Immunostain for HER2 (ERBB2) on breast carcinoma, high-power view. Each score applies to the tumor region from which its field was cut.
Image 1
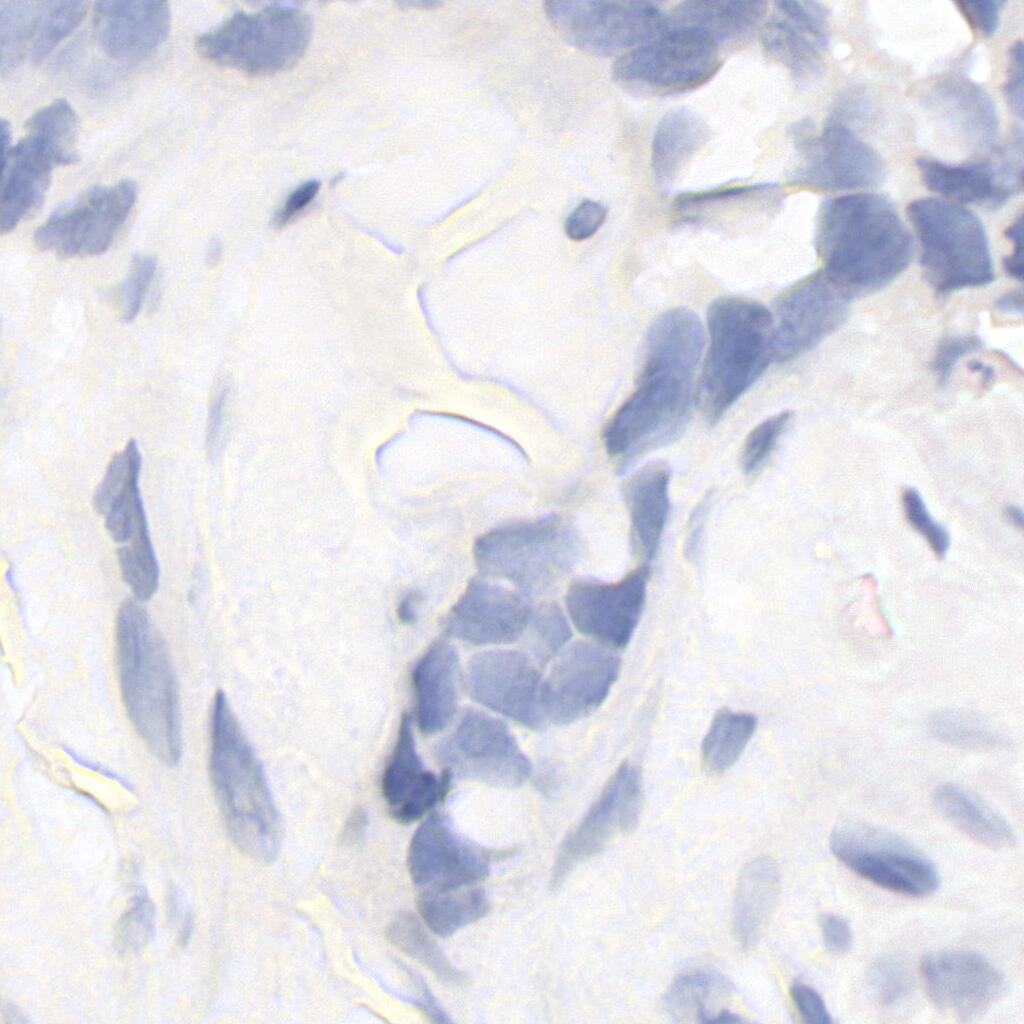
IHC score of the tumor region: 0 (negative).
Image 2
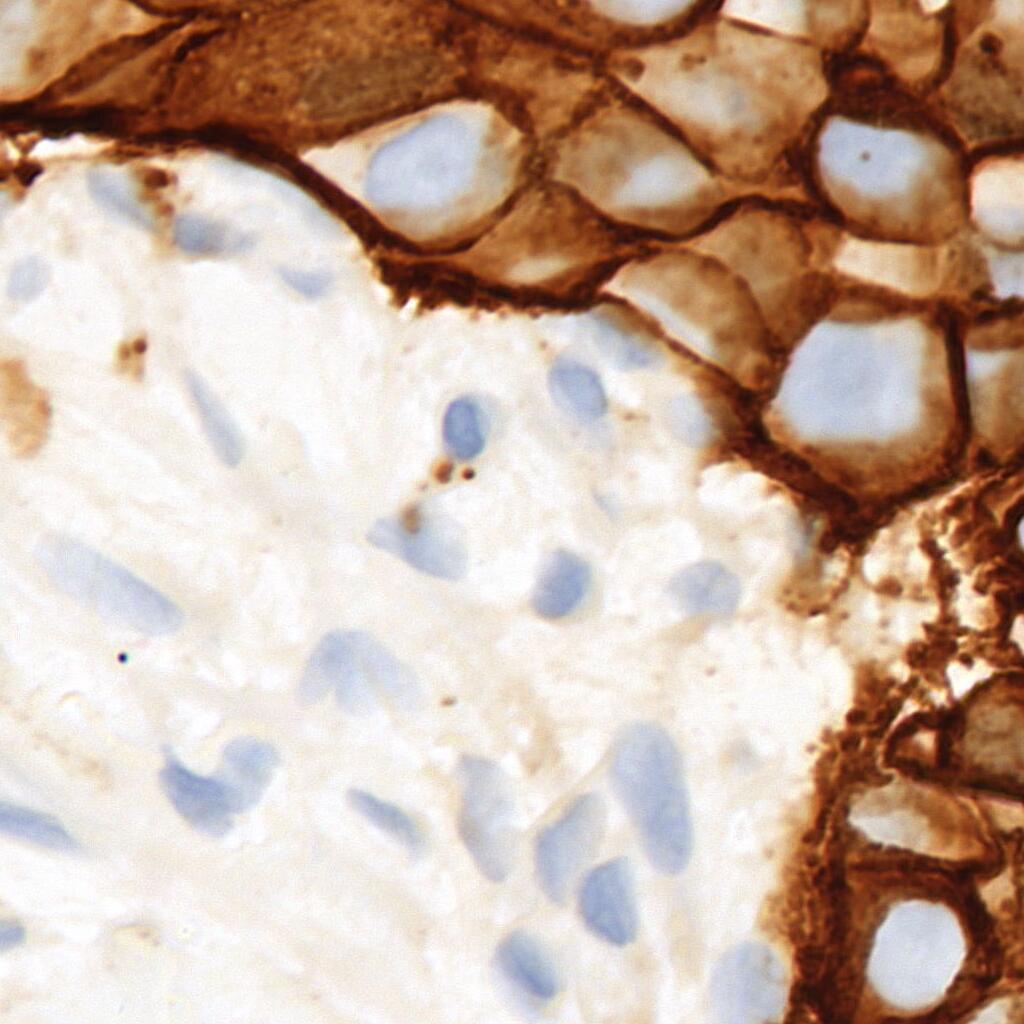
IHC score of the tumor region: 3+, positive. This score means intense, complete circumferential membrane staining in over 10% of tumor cells.
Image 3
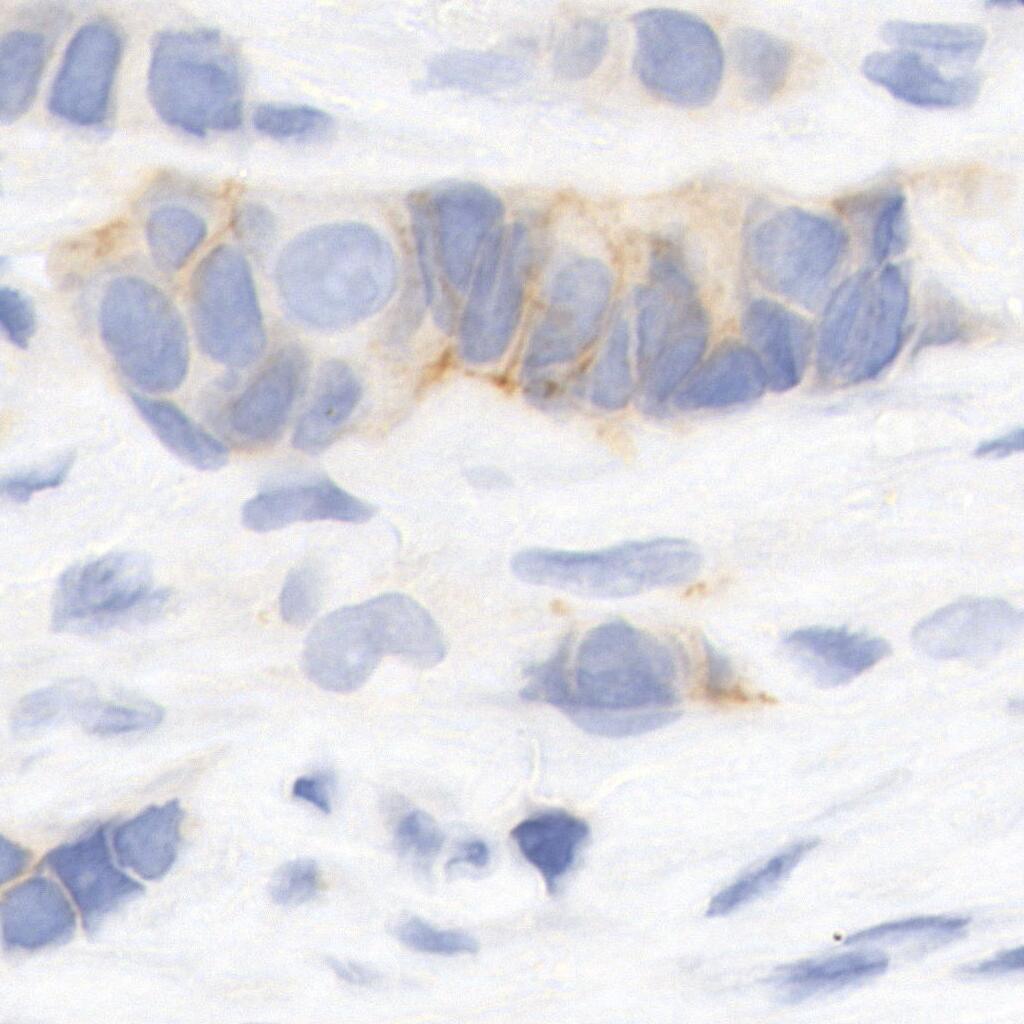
The region is negative for HER2 by immunohistochemistry (score 1+).